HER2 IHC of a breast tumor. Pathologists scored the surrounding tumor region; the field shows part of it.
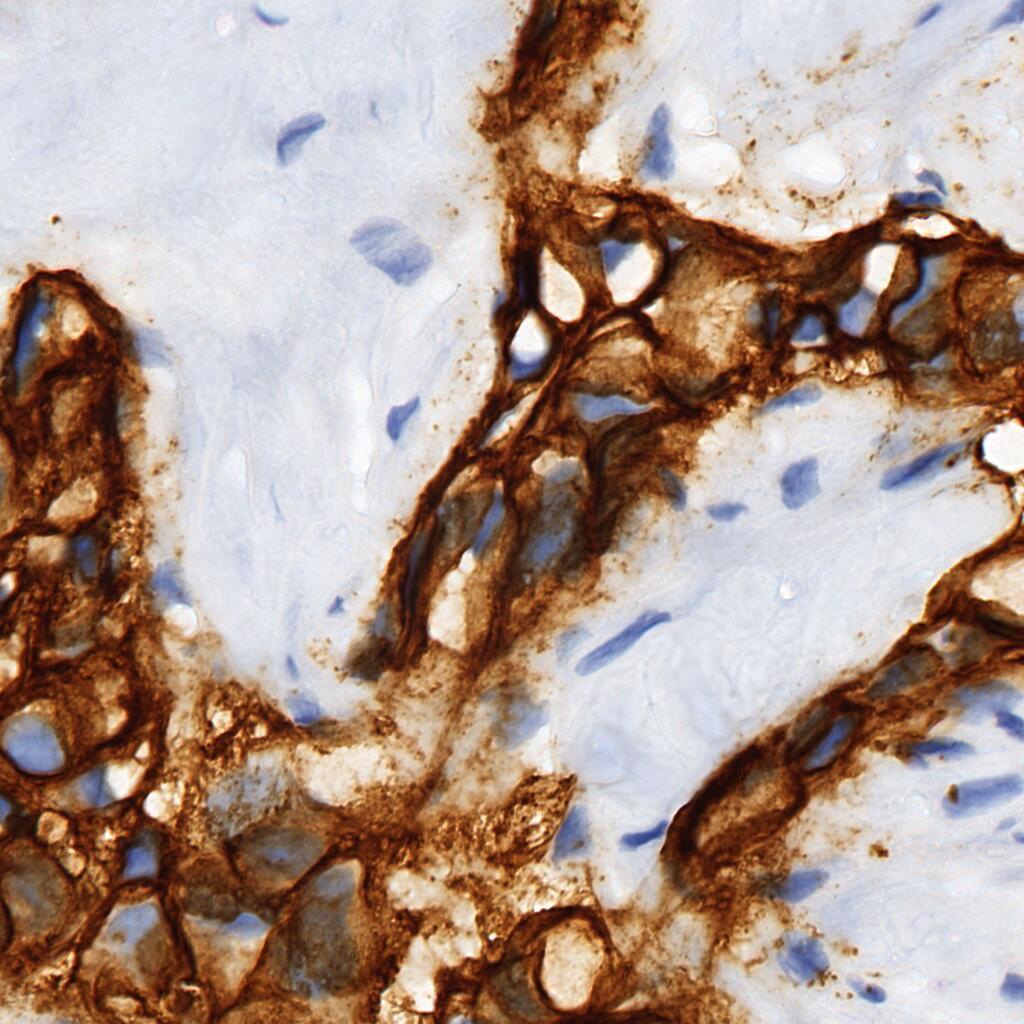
The region is positive for HER2 by immunohistochemistry (score 3+).